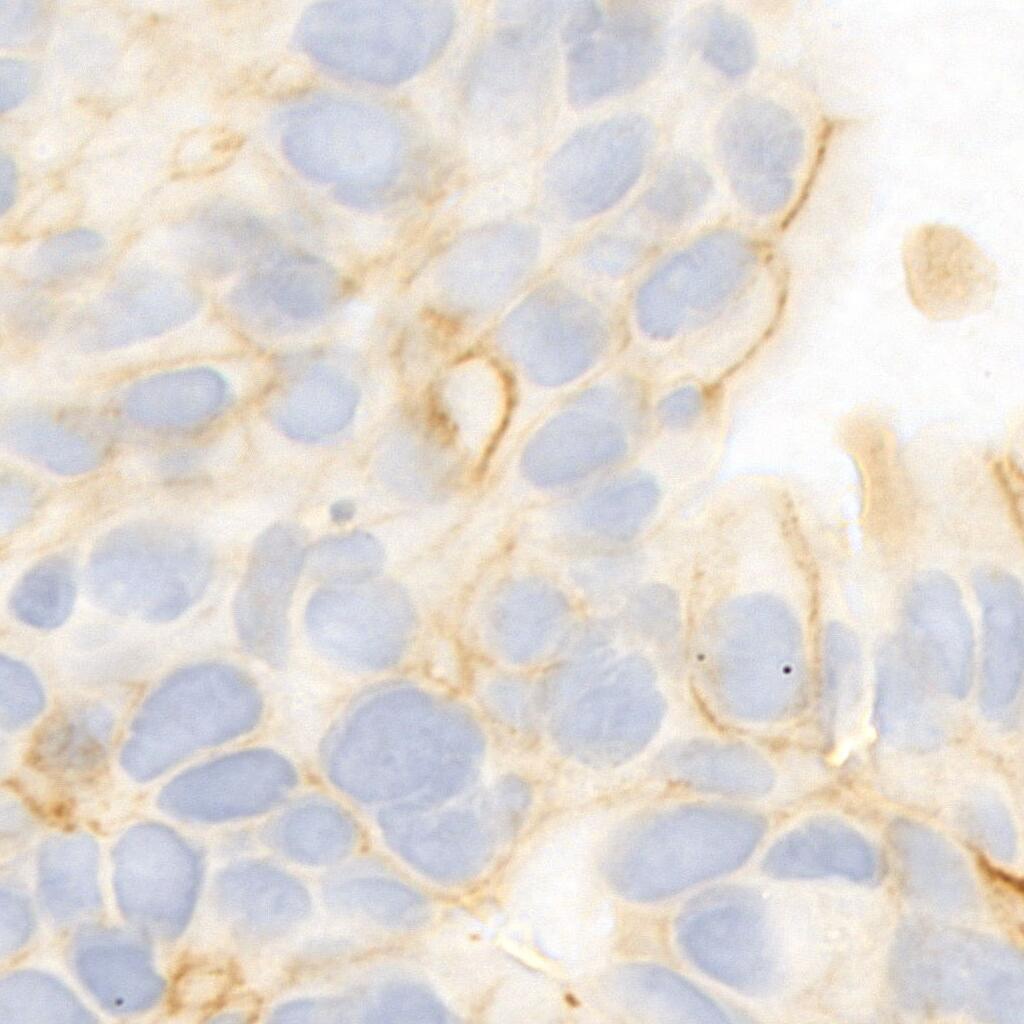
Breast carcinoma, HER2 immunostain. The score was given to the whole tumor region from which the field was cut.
IHC score of the tumor region: 1+, negative. This score means faint or weak, incomplete membrane staining. One field does not decide a patient's score, which is read over all tumor cells in the specimen.